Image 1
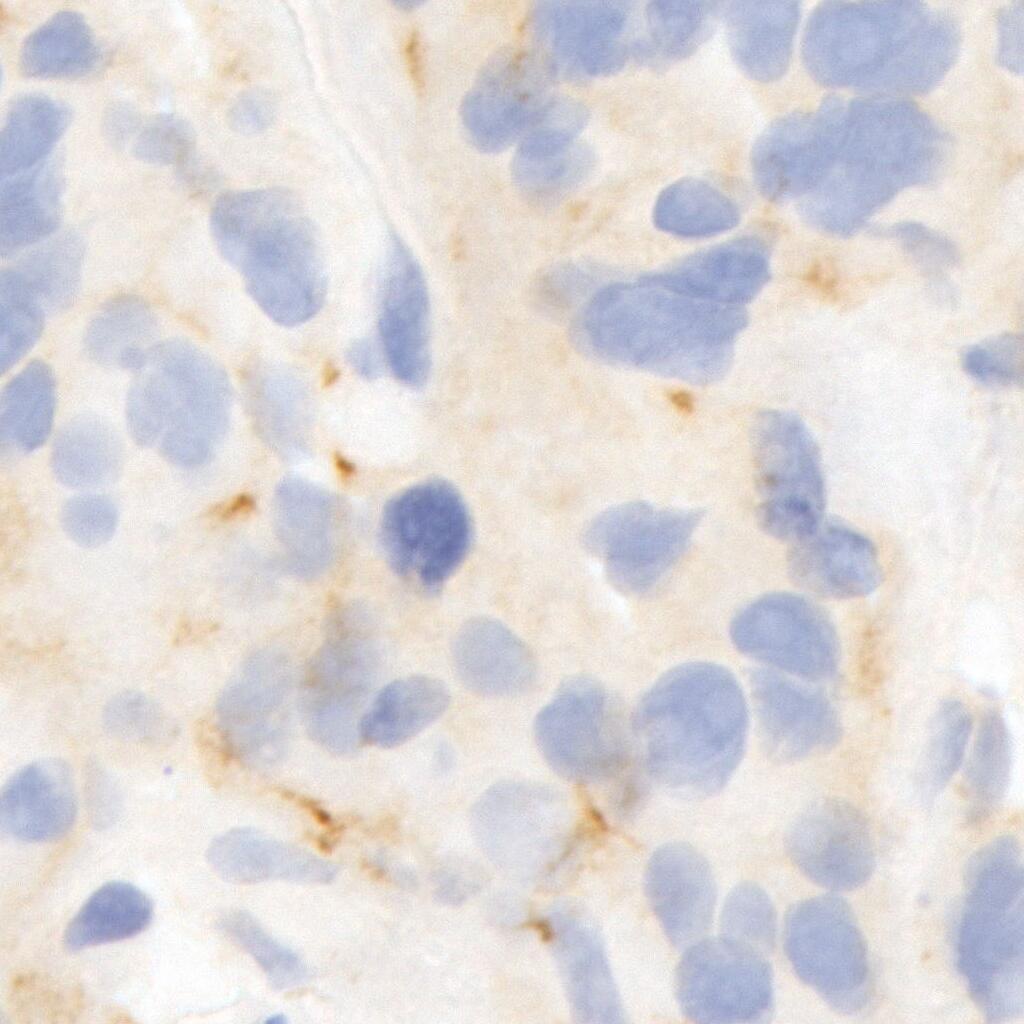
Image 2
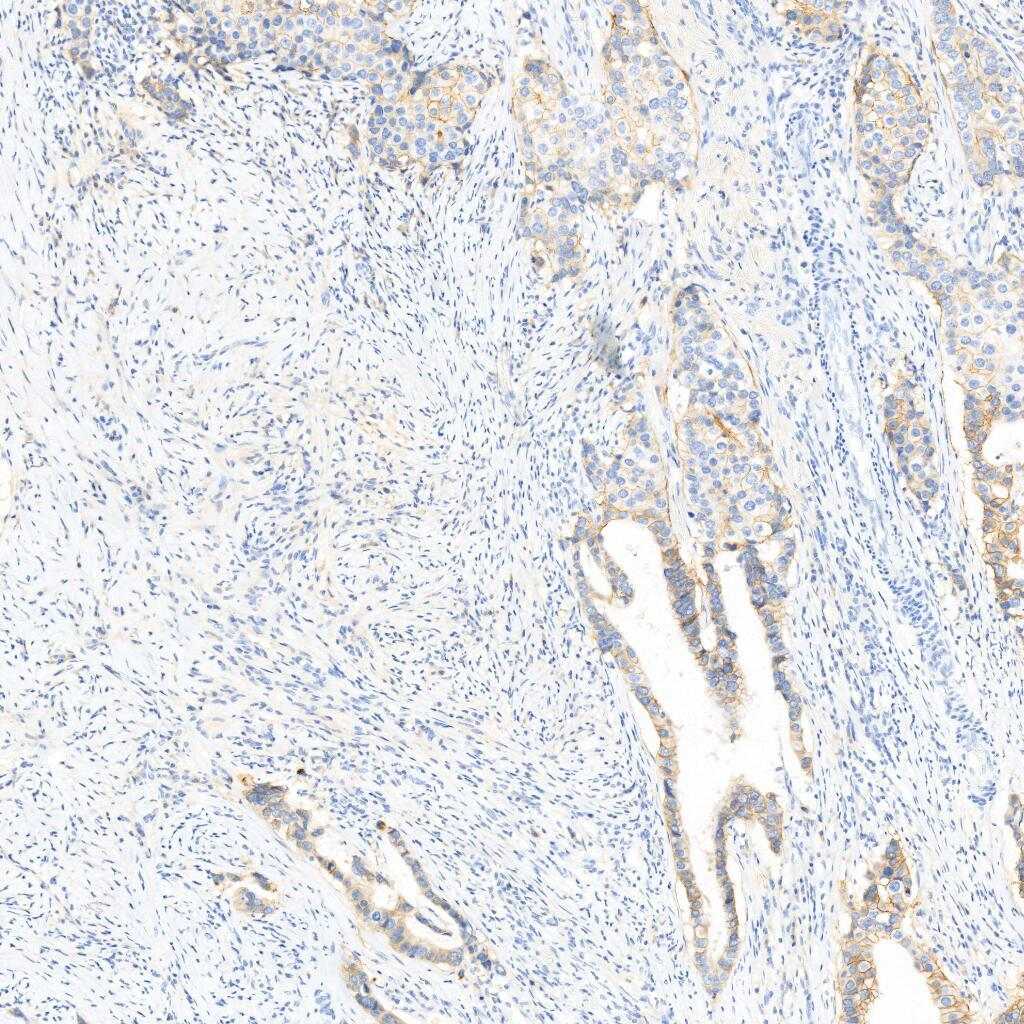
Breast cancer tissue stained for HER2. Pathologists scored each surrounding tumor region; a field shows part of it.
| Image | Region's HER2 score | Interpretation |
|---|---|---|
| 1 | 1+ | negative |
| 2 | 2+ | equivocal |